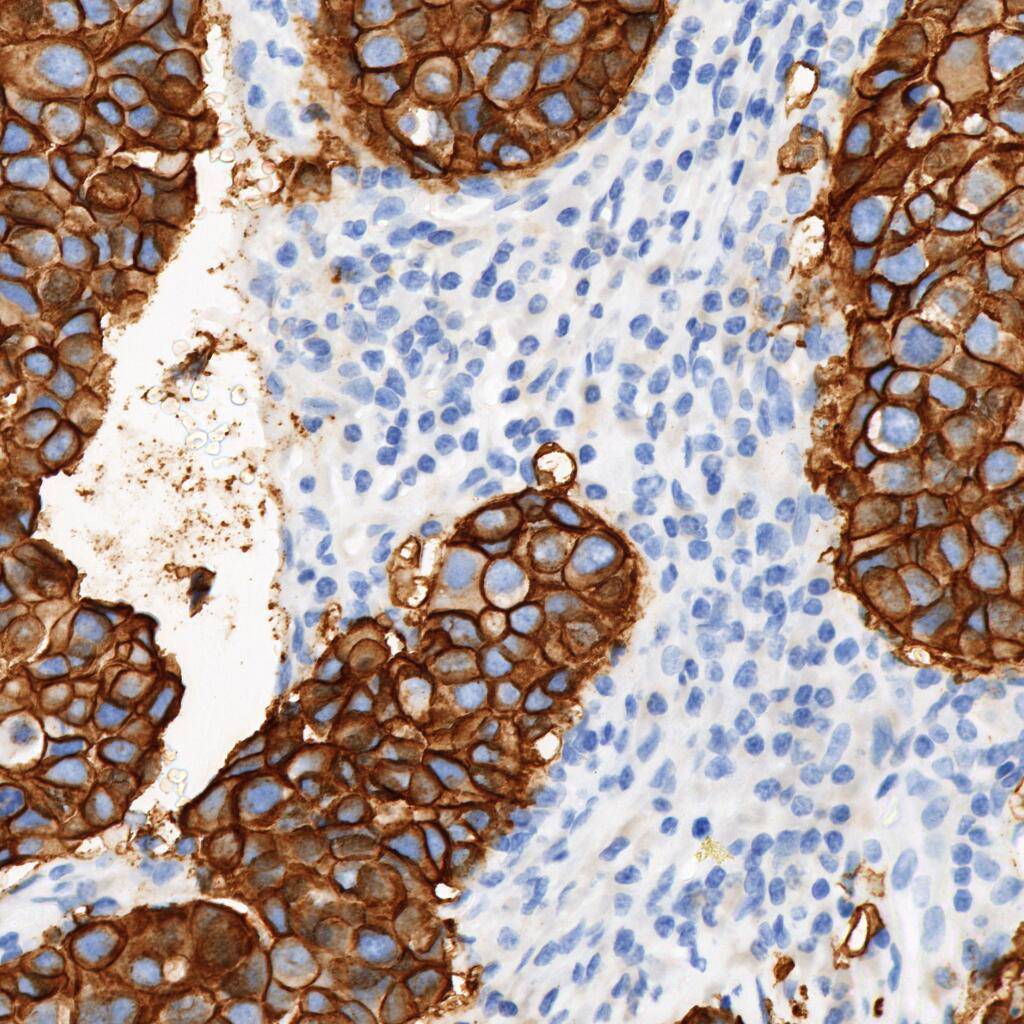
HER2 immunohistochemistry of breast cancer at high magnification.
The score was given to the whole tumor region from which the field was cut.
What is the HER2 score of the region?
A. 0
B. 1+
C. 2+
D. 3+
D. 3+